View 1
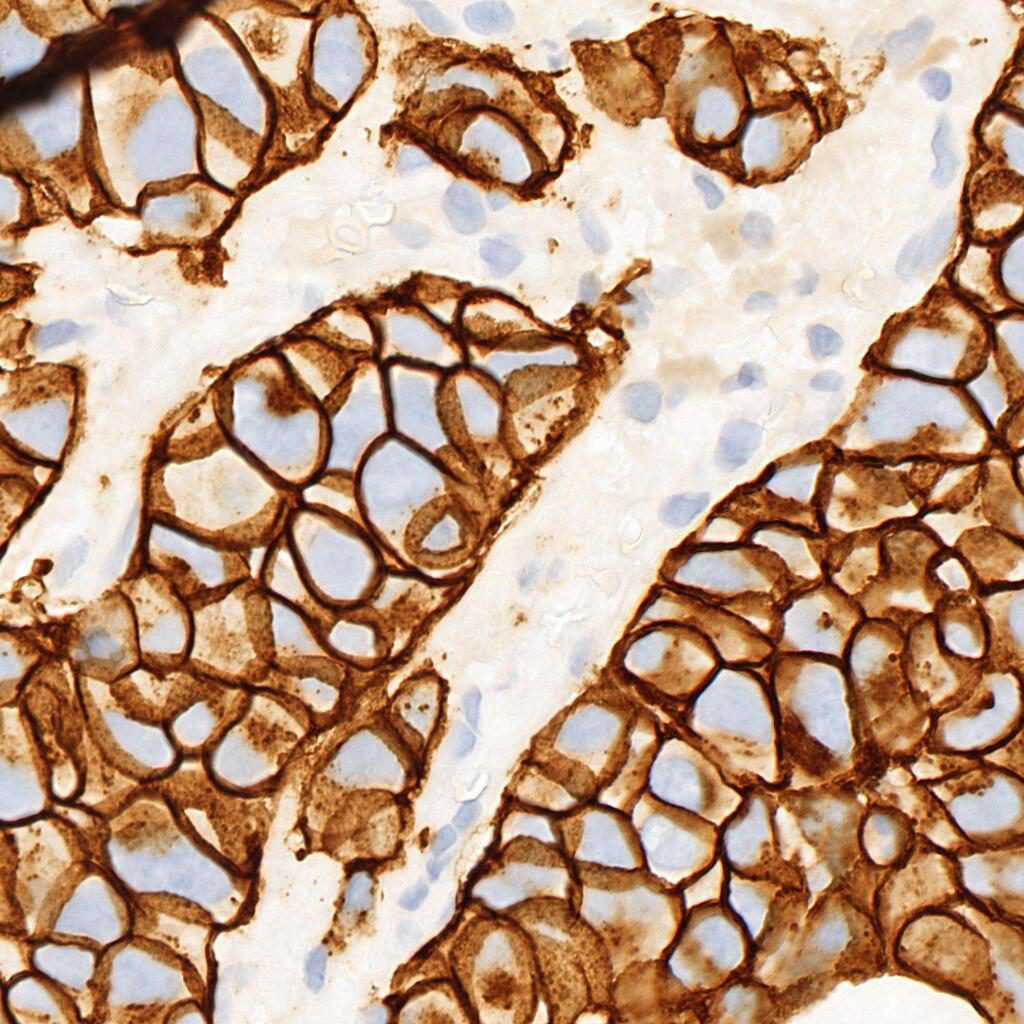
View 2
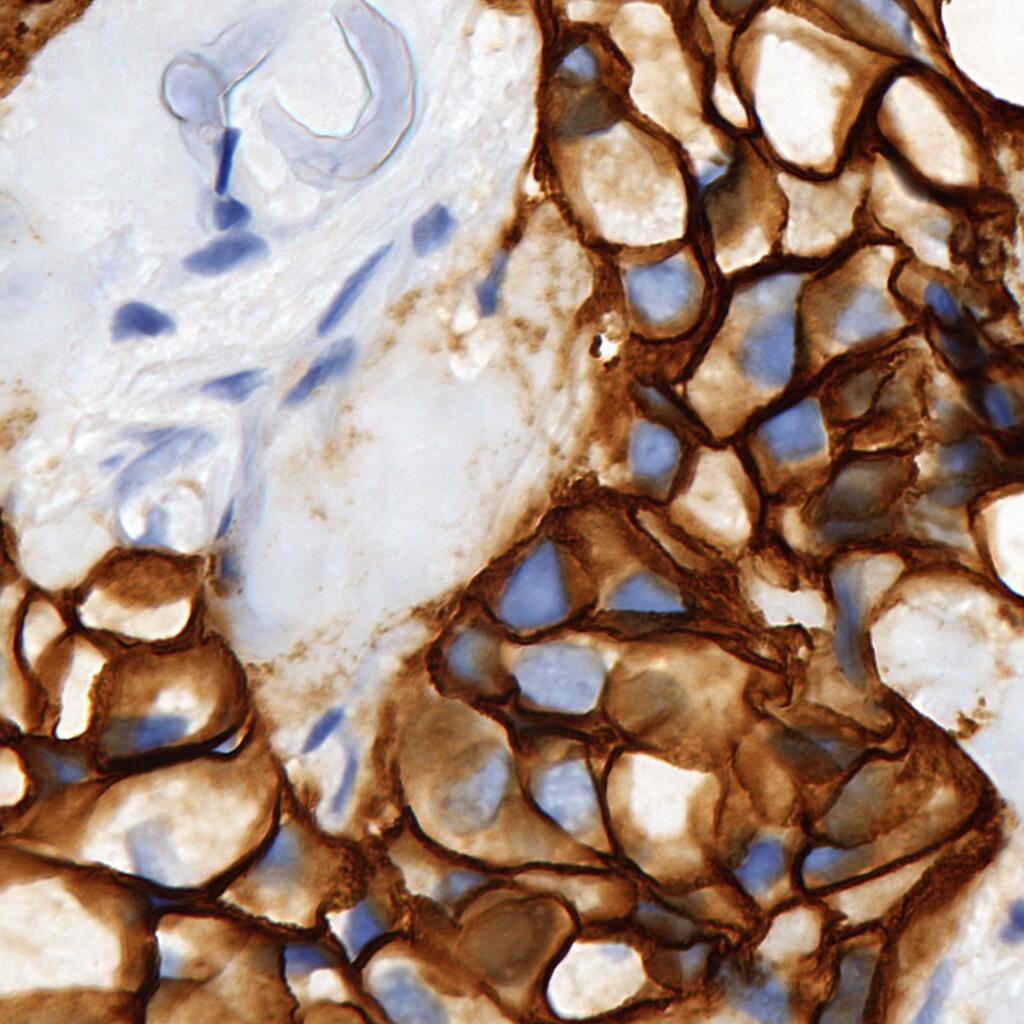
Breast carcinoma, HER2 immunostain.
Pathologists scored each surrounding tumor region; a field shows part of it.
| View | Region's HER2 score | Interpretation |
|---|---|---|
| 1 | 3+ | positive |
| 2 | 3+ | positive |